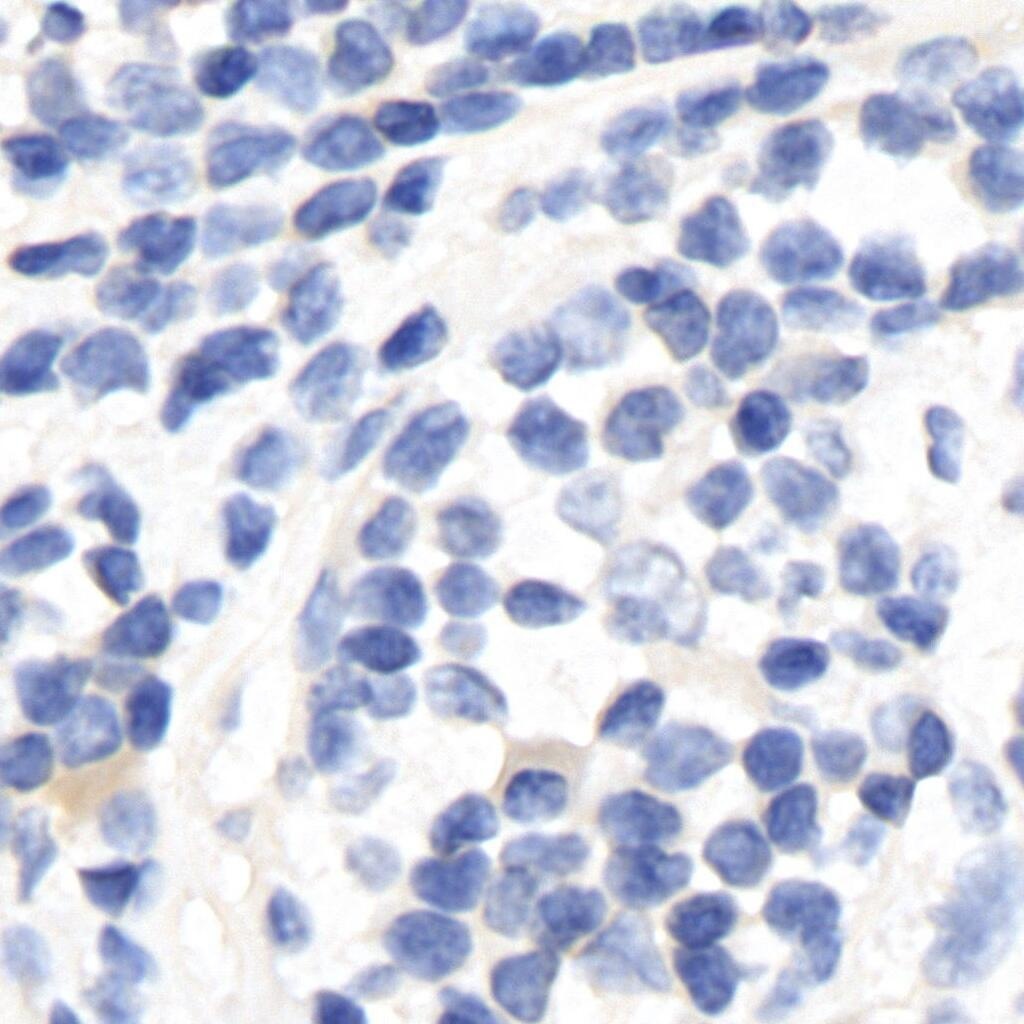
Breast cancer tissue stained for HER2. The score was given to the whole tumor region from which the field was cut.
The region is negative for HER2 by immunohistochemistry (score 0).